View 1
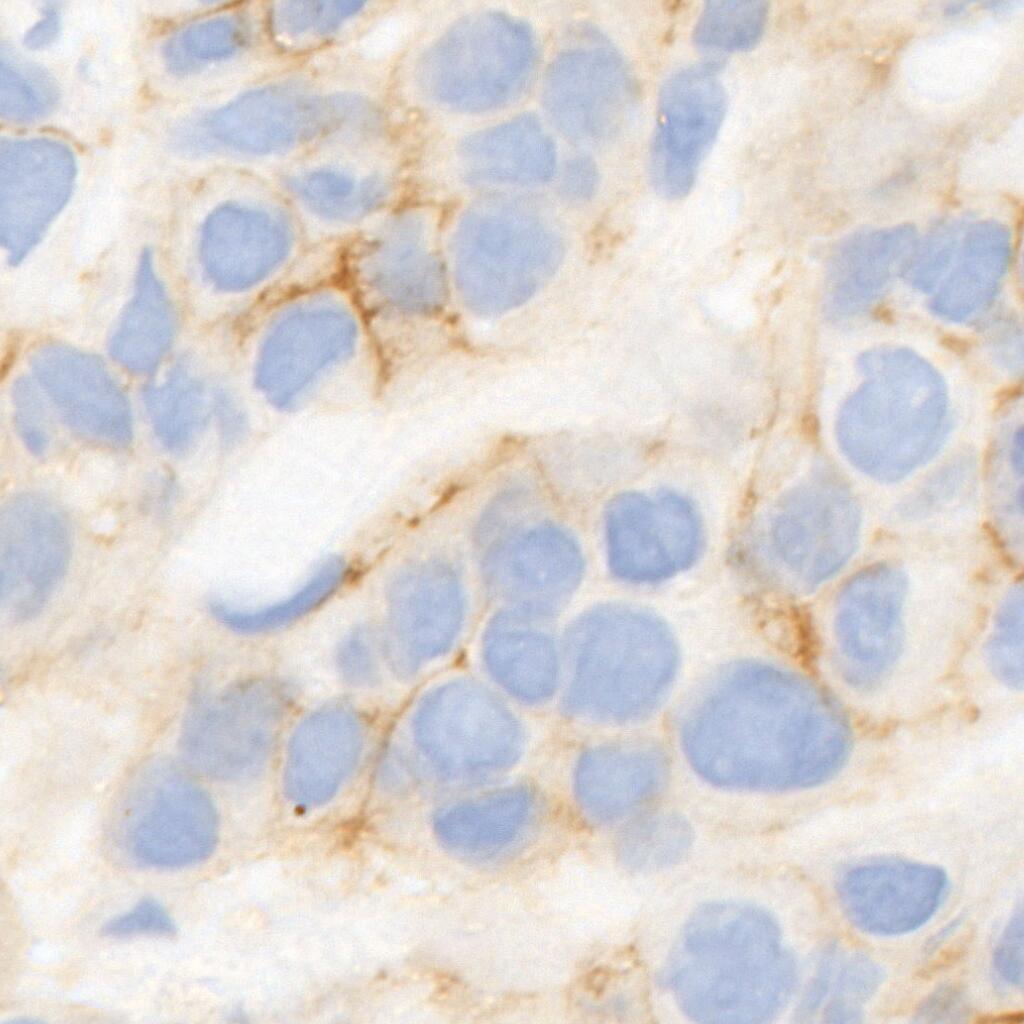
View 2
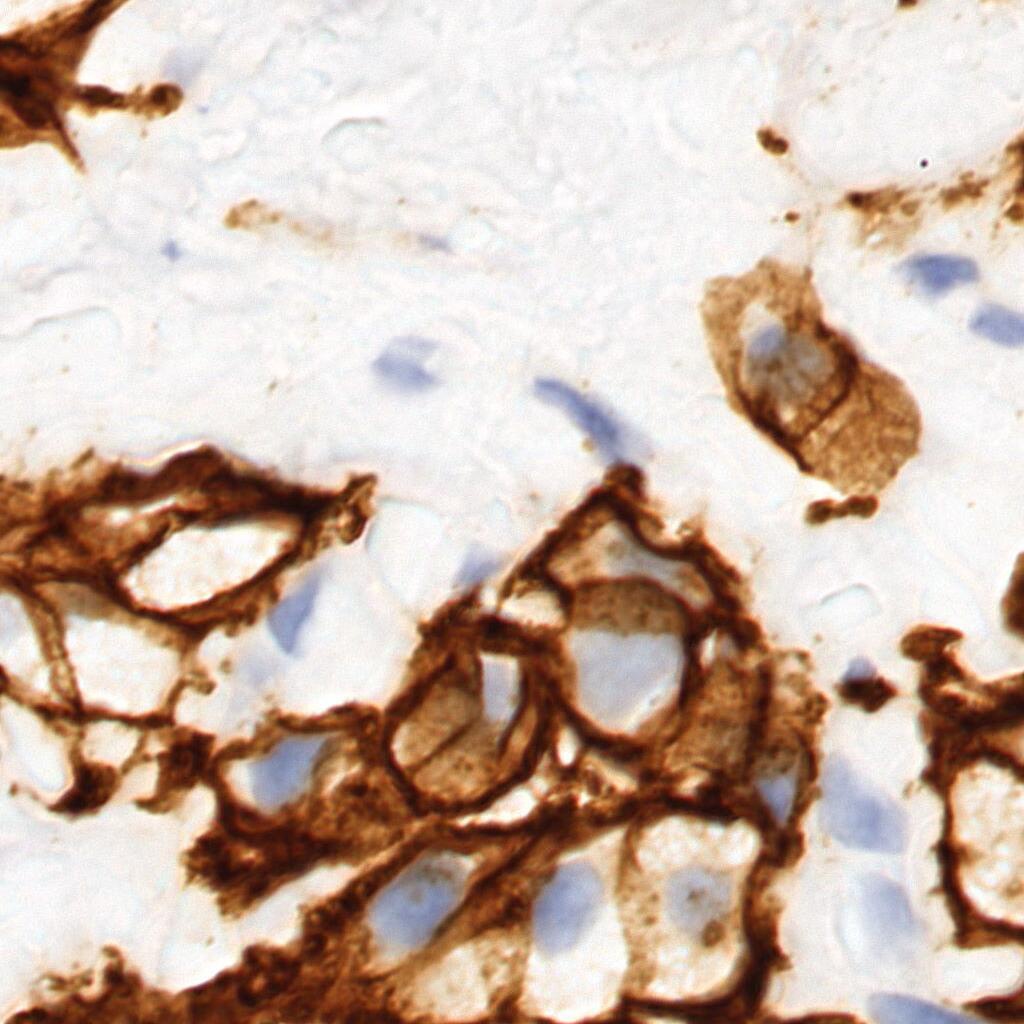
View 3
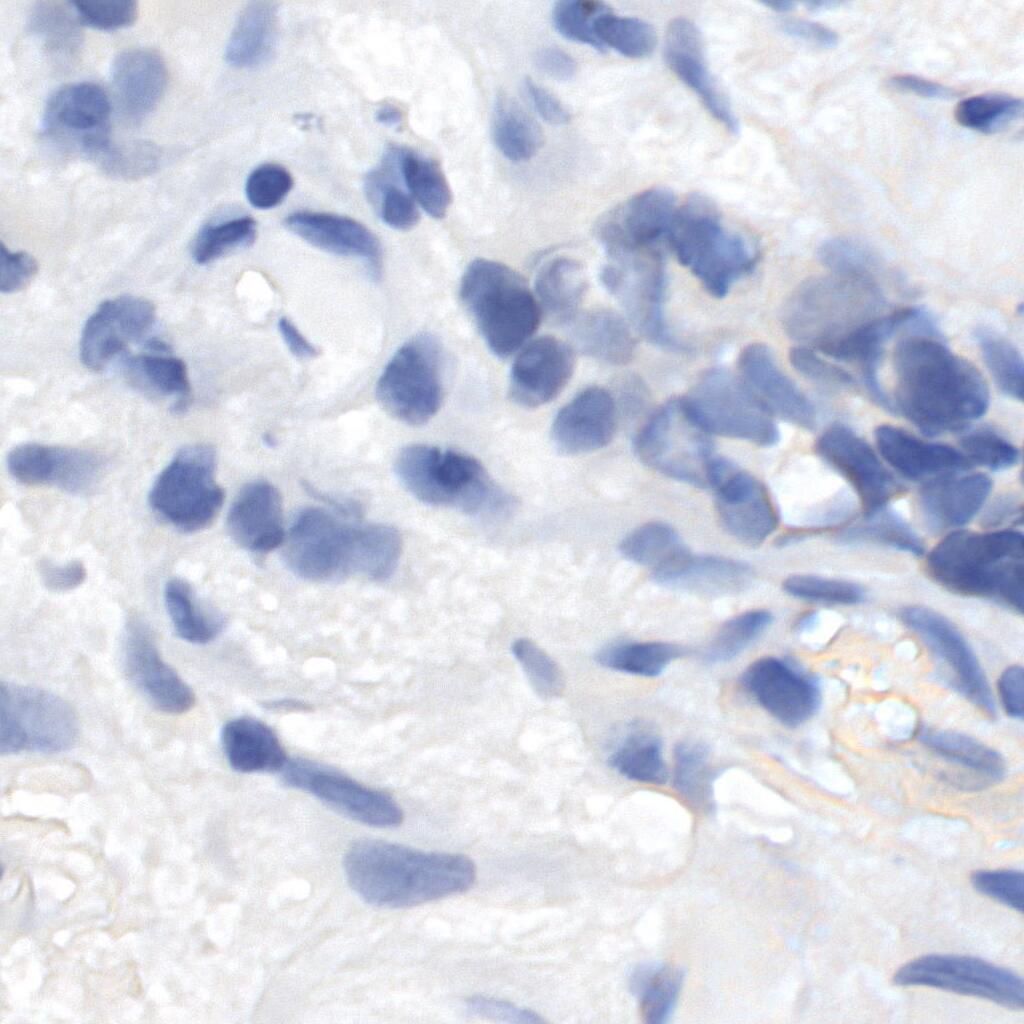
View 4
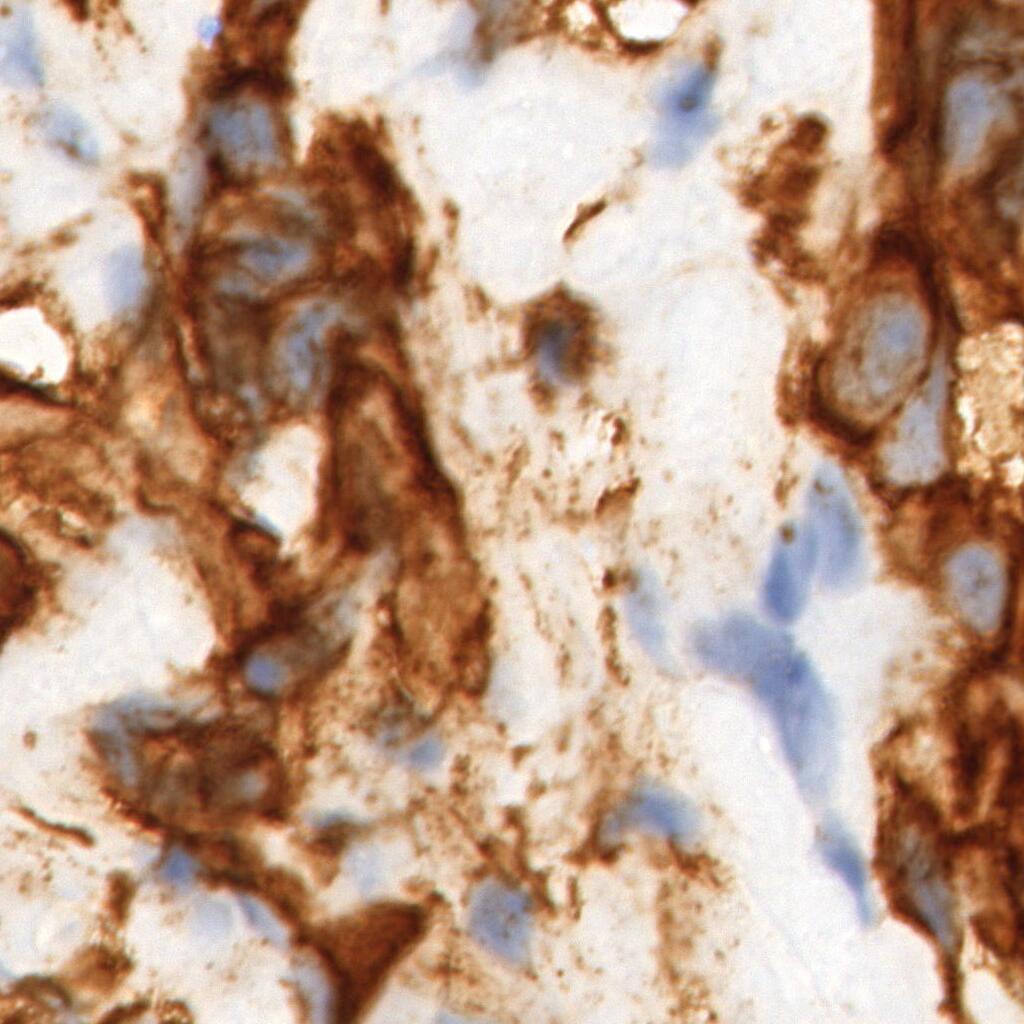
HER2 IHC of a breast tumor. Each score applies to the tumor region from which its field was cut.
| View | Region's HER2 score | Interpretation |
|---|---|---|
| 1 | 1+ | negative |
| 2 | 3+ | positive |
| 3 | 0 | negative |
| 4 | 3+ | positive |